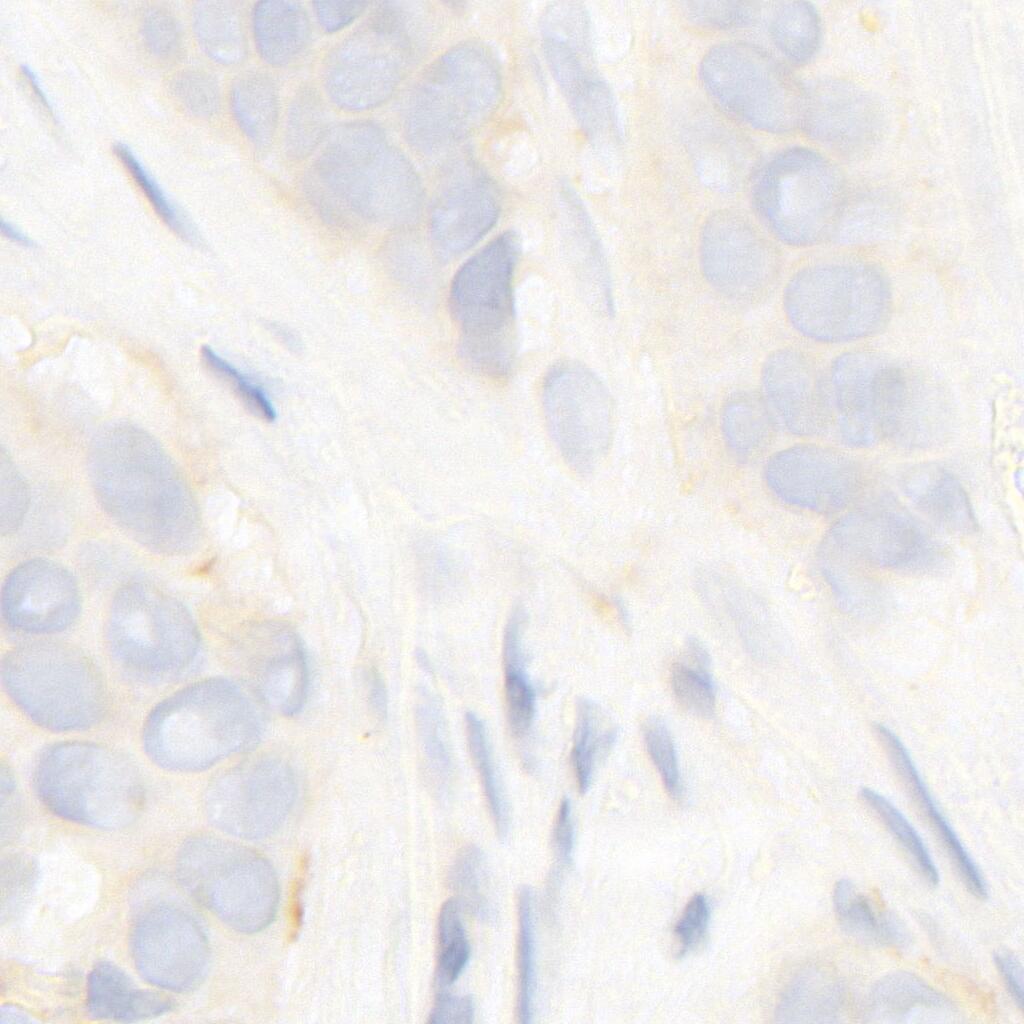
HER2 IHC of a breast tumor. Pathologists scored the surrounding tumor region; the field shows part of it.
IHC score of the tumor region: 0
Interpretation: negative